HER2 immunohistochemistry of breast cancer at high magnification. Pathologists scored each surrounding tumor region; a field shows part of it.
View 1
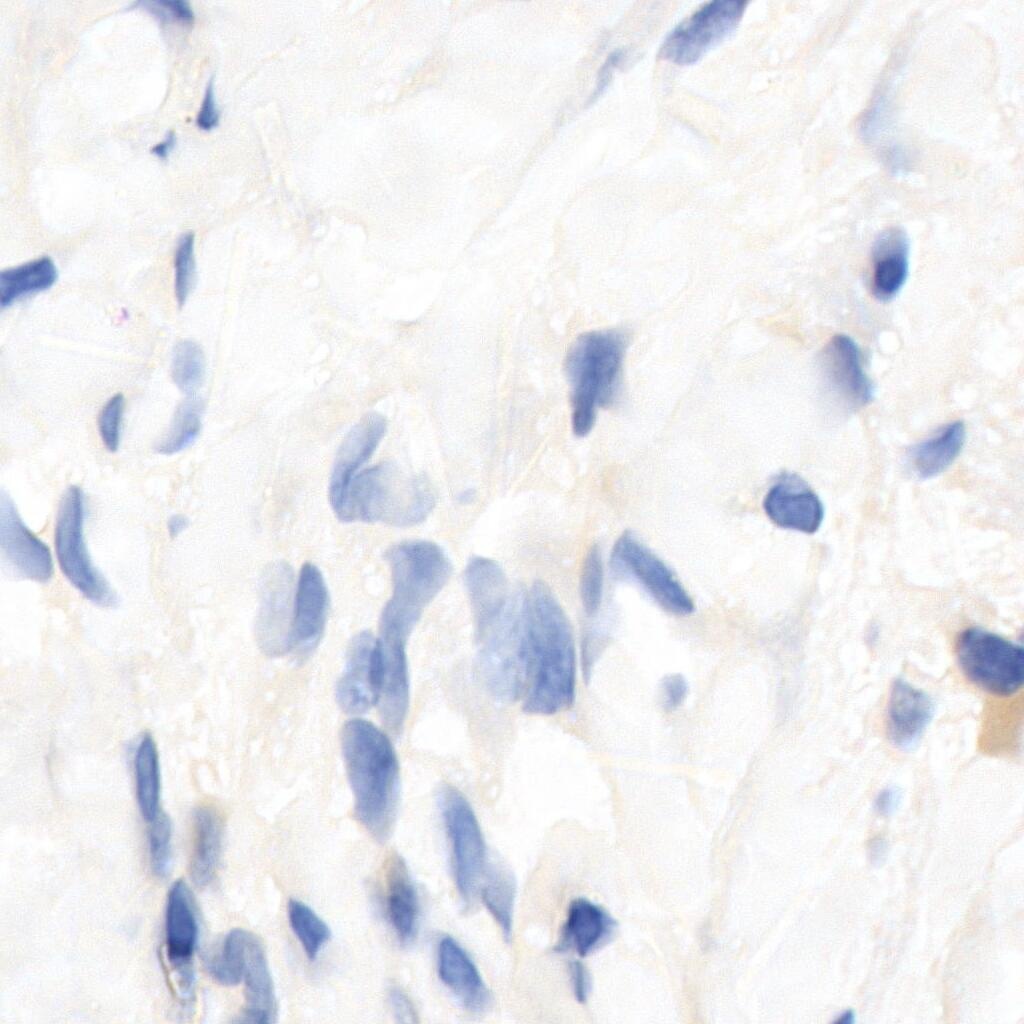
HER2 score of the region: 0
Interpretation: negative
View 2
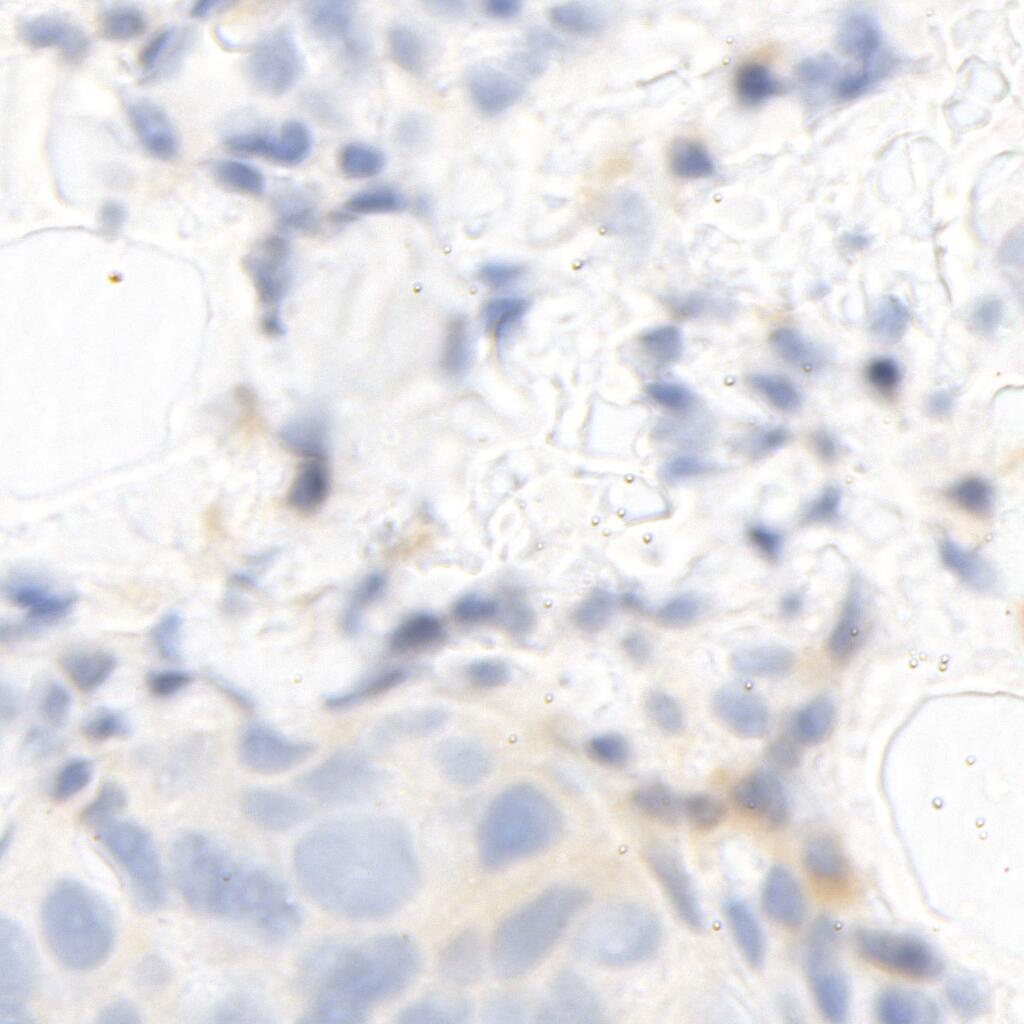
IHC score of the tumor region: 0
Interpretation: negative
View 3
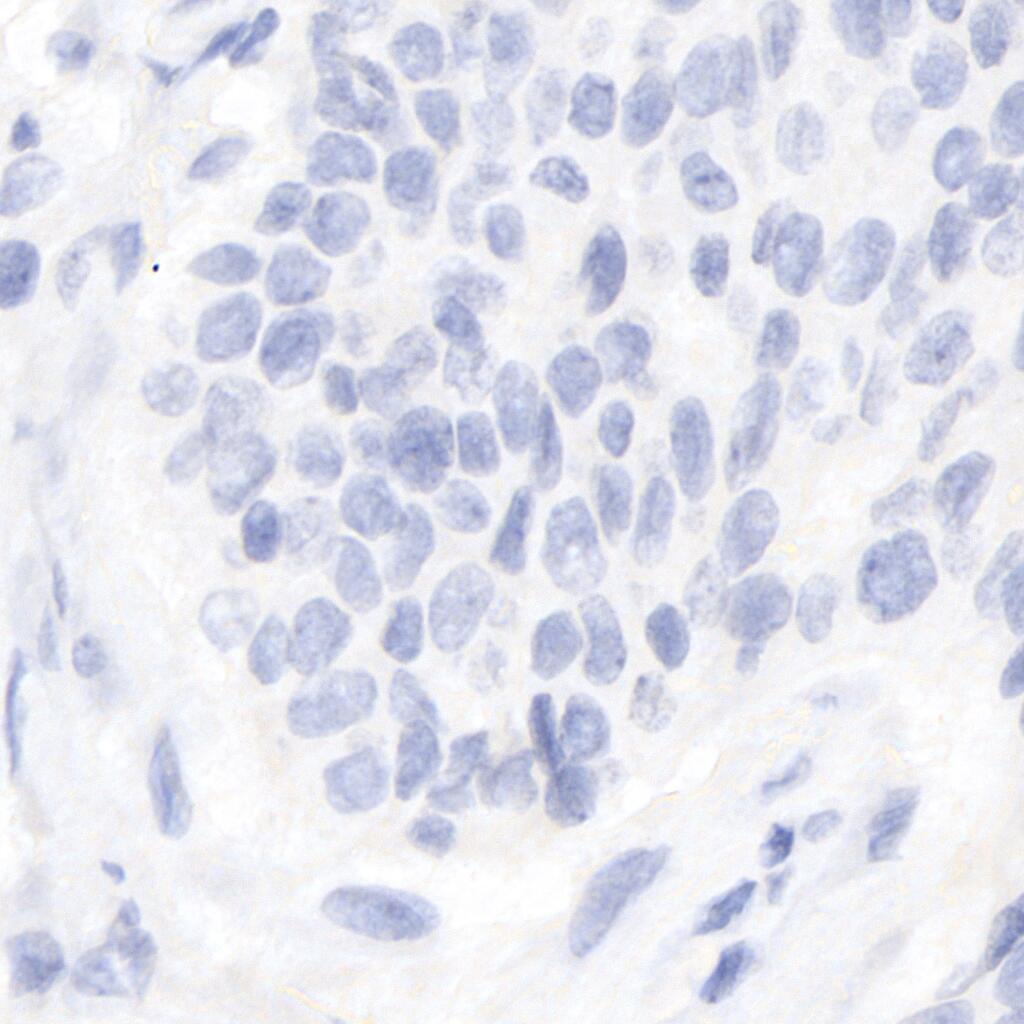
HER2 score of the region: 0
Interpretation: negative
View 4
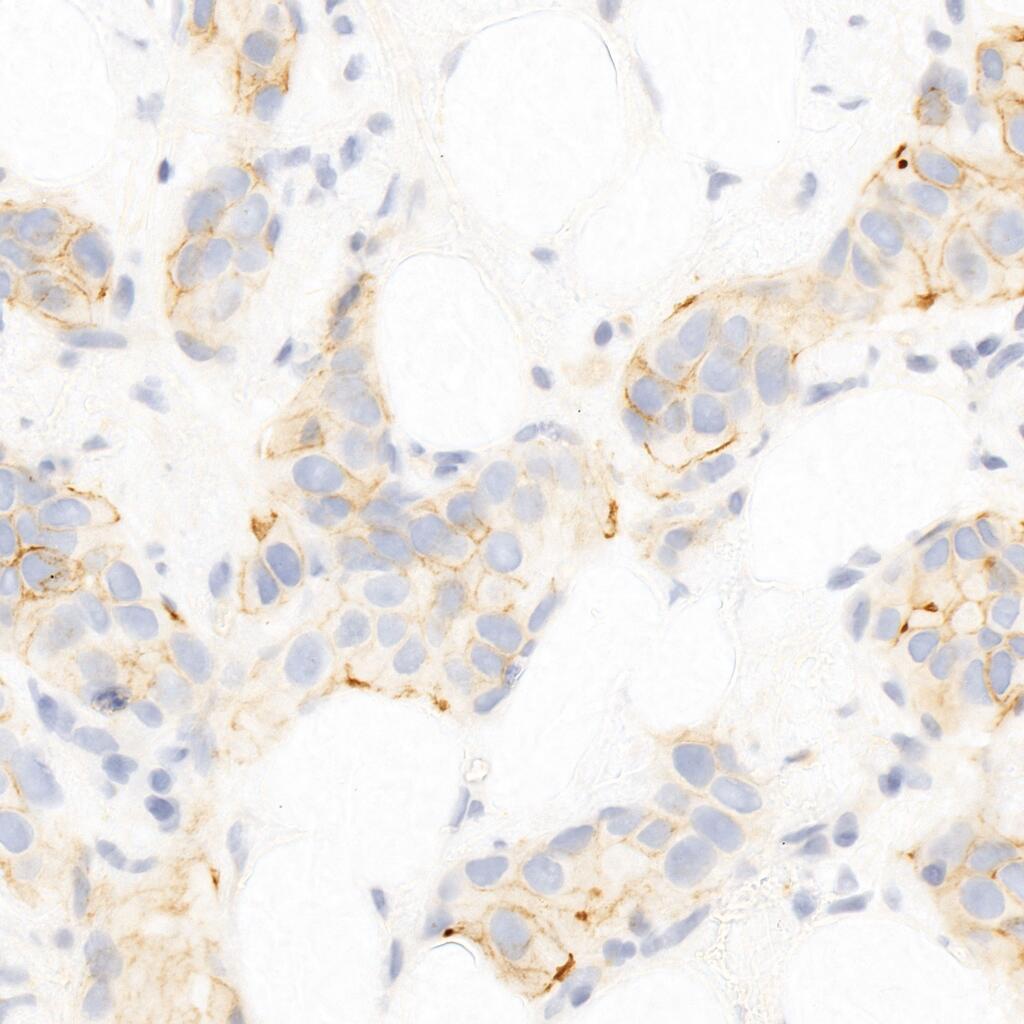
Region's HER2 IHC score: 1+
Interpretation: negative